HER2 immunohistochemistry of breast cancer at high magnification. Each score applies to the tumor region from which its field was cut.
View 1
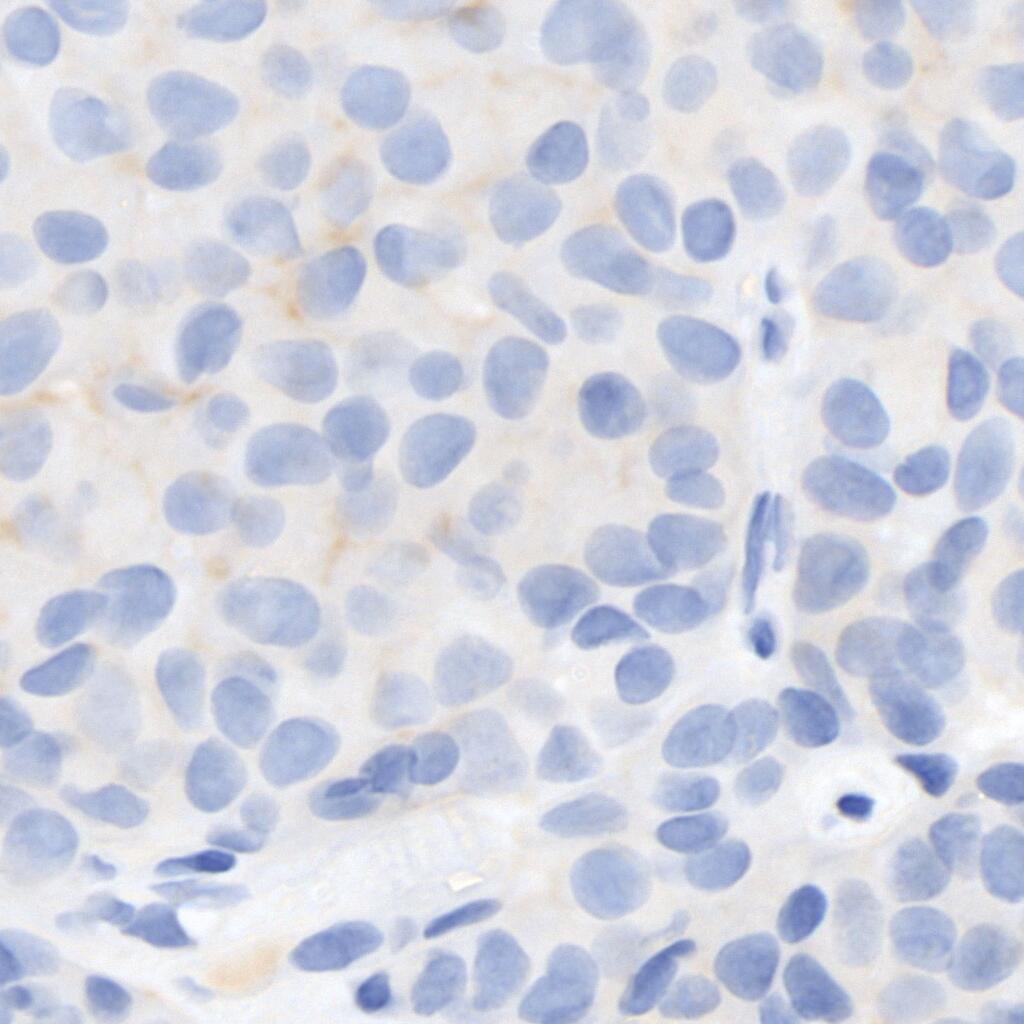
{"region_her2_score": "0", "interpretation": "negative"}
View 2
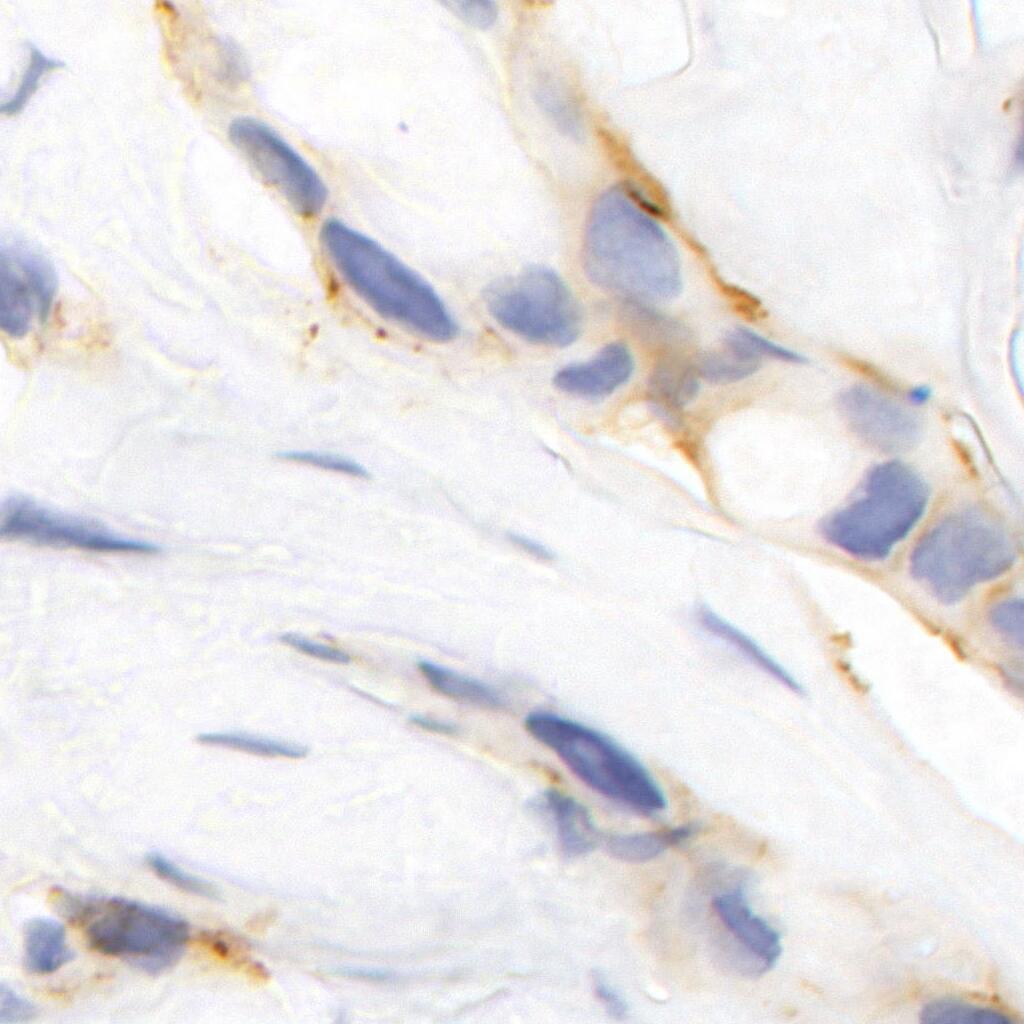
{"region_her2_score": "1+", "interpretation": "negative"}
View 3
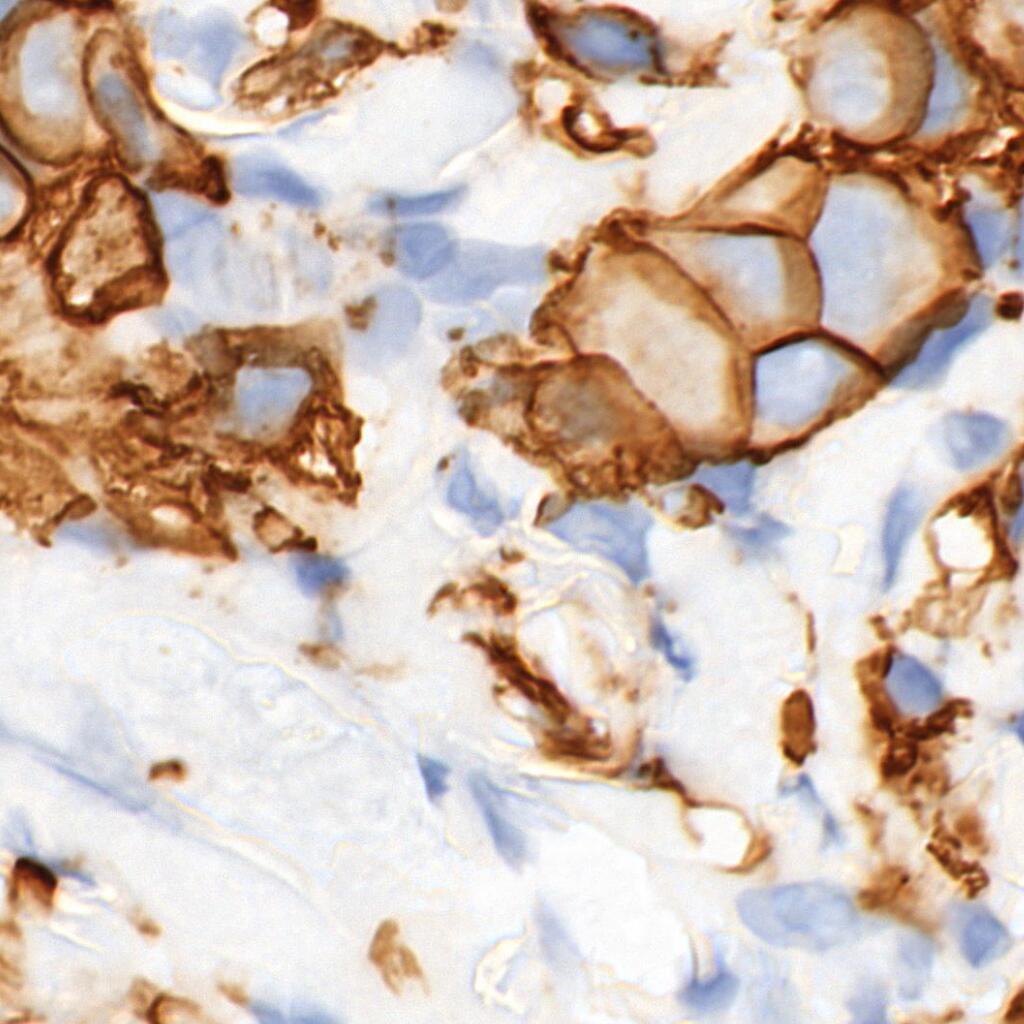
{"region_her2_score": "3+", "interpretation": "positive"}